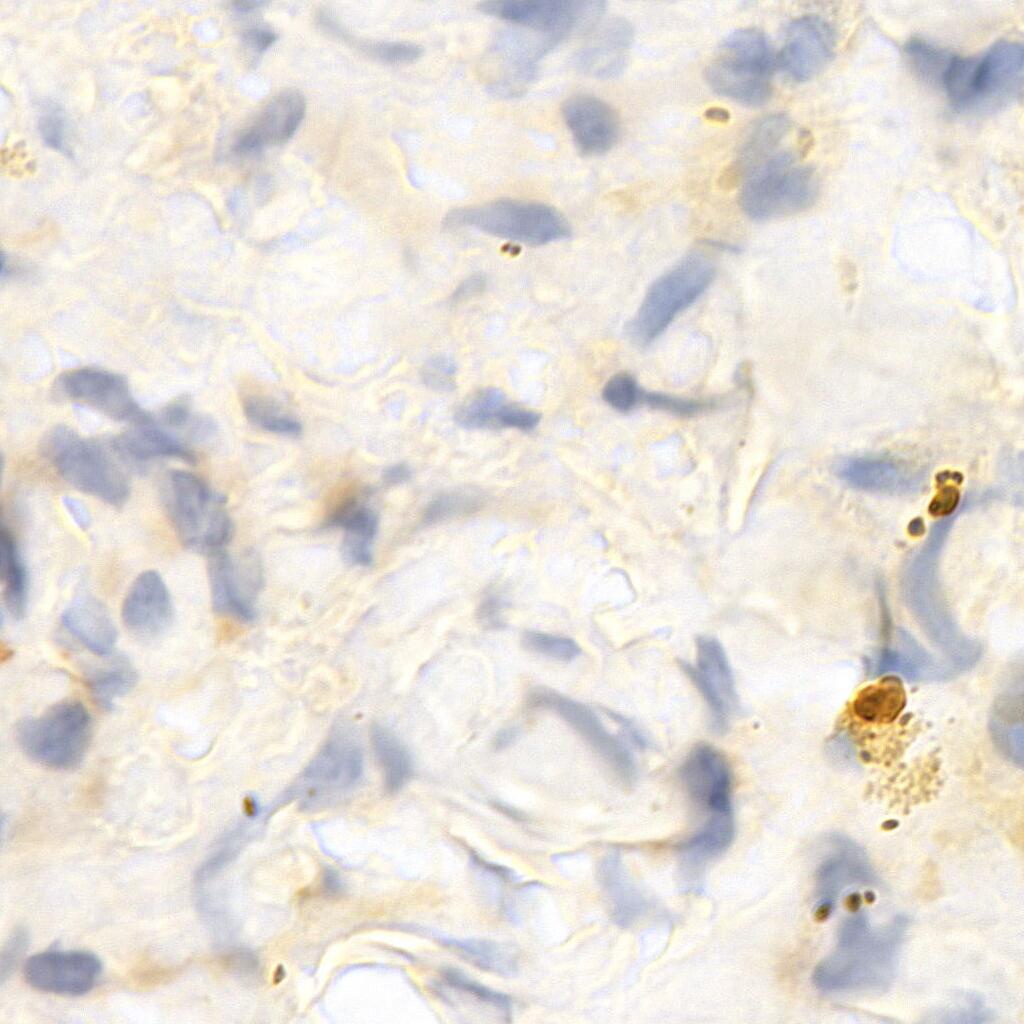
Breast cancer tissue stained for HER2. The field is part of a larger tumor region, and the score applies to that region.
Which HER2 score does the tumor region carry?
The region is negative for HER2 by immunohistochemistry (score 1+). One field does not decide a patient's score, which is read over all tumor cells in the specimen.